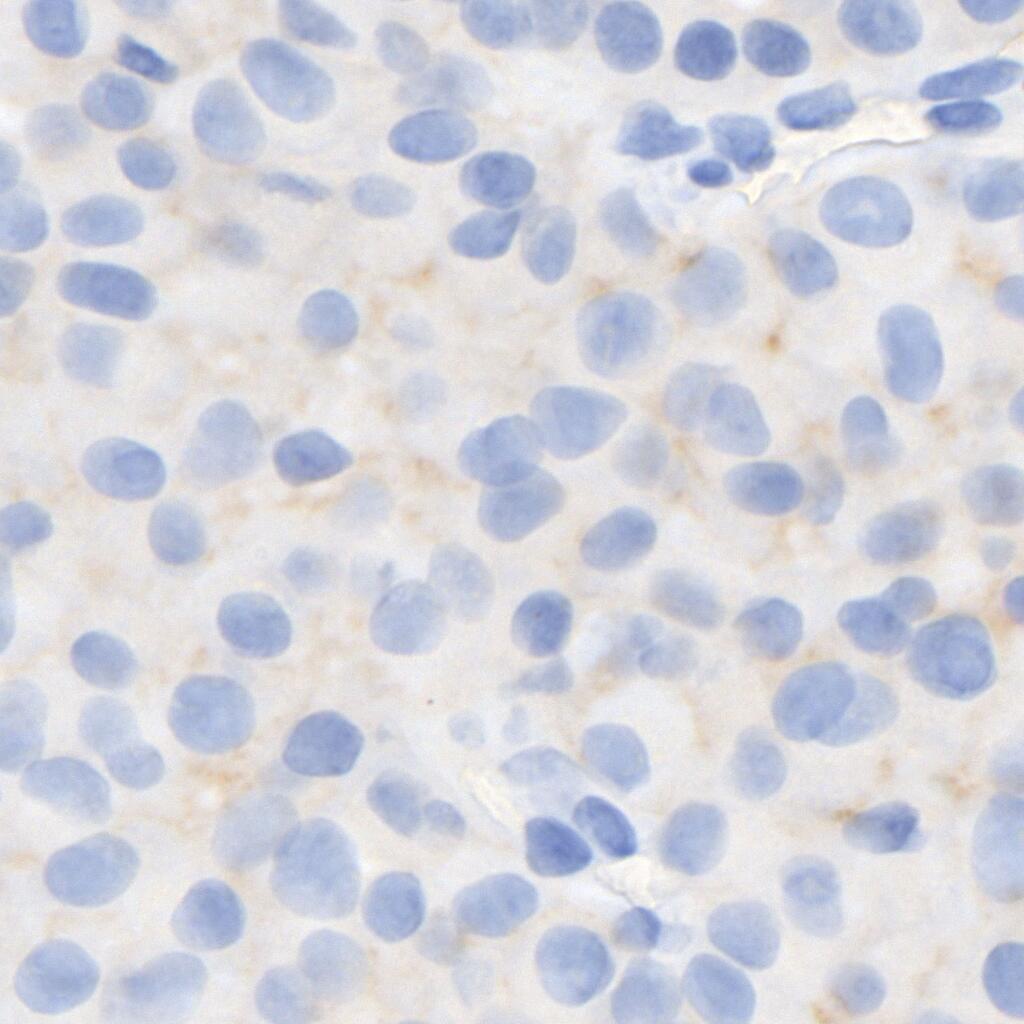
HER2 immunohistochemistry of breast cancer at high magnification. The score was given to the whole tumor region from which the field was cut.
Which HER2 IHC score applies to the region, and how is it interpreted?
The region is negative for HER2 by immunohistochemistry (score 0).